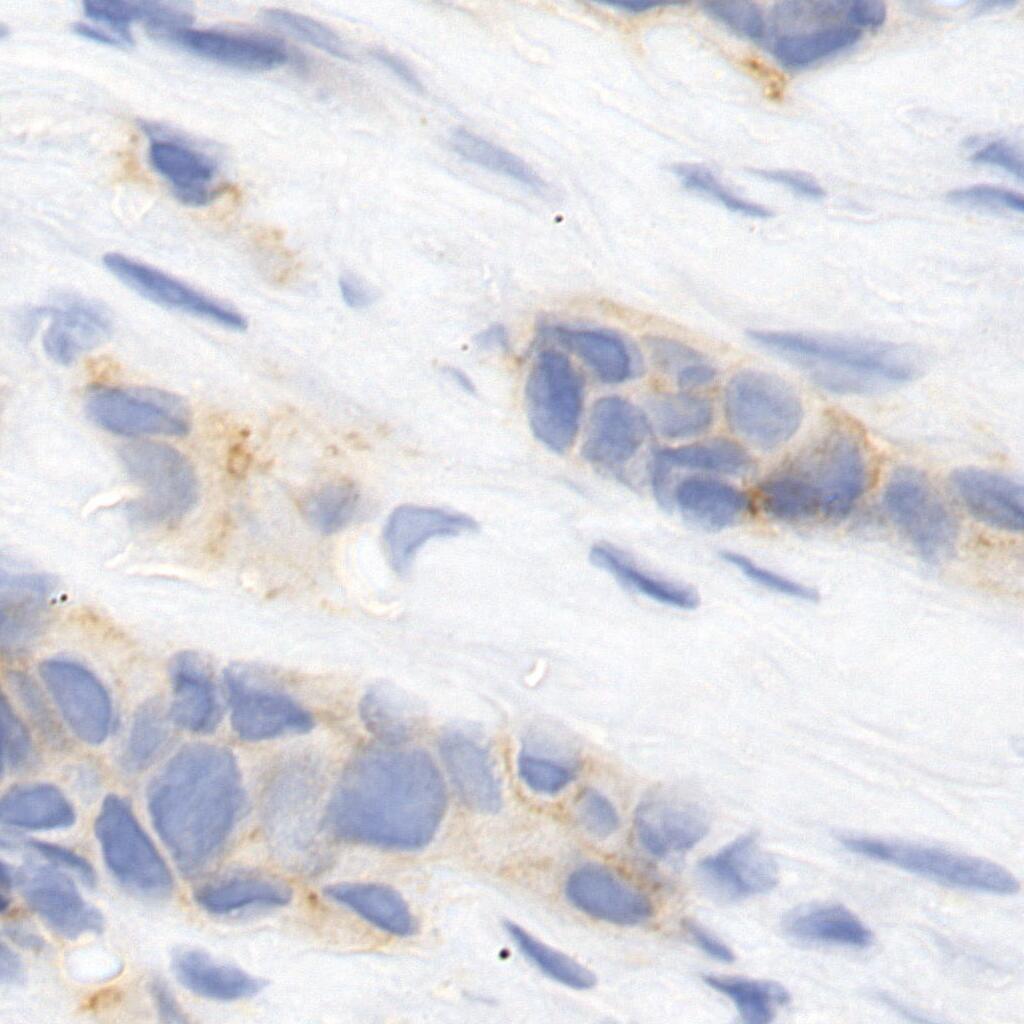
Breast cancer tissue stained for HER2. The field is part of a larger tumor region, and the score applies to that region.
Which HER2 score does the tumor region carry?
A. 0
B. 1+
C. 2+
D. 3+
B. 1+